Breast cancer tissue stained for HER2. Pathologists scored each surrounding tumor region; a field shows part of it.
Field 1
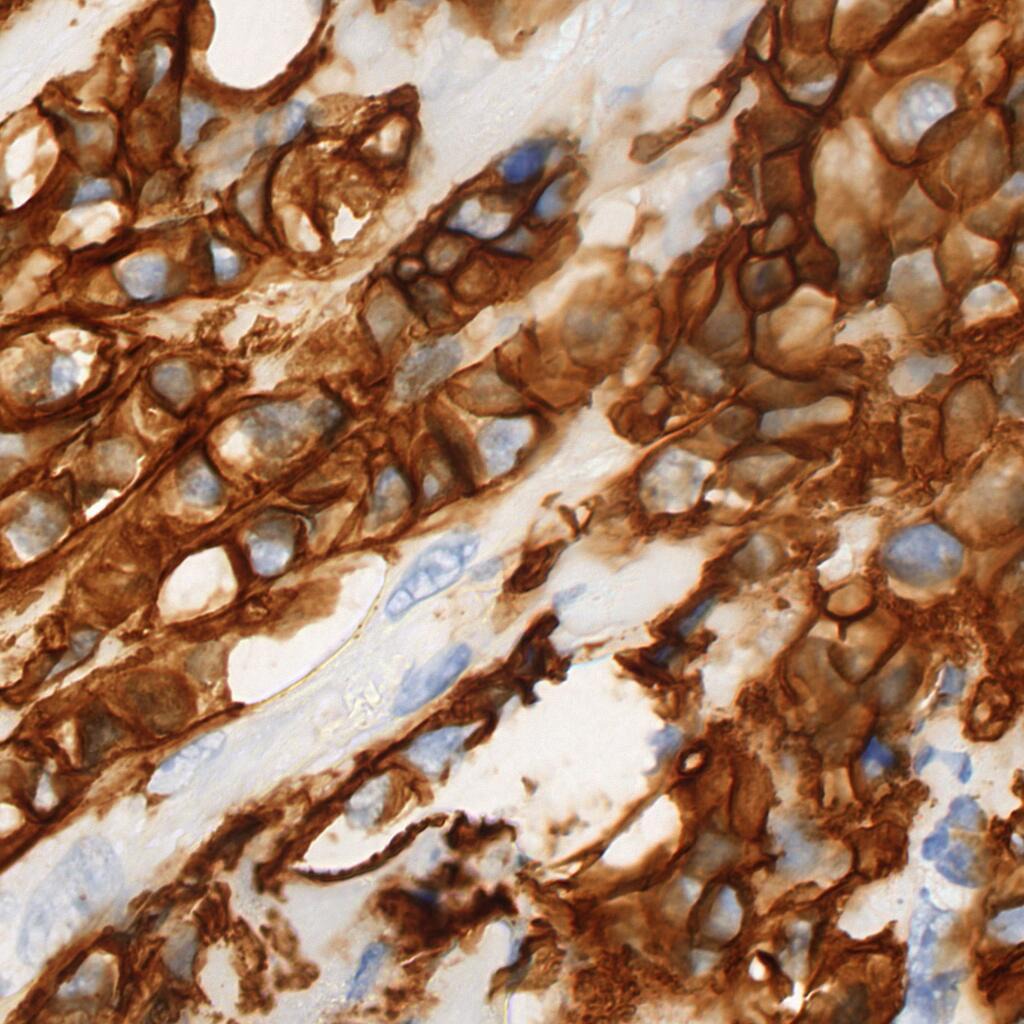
IHC score of the tumor region: 3+
Interpretation: positive
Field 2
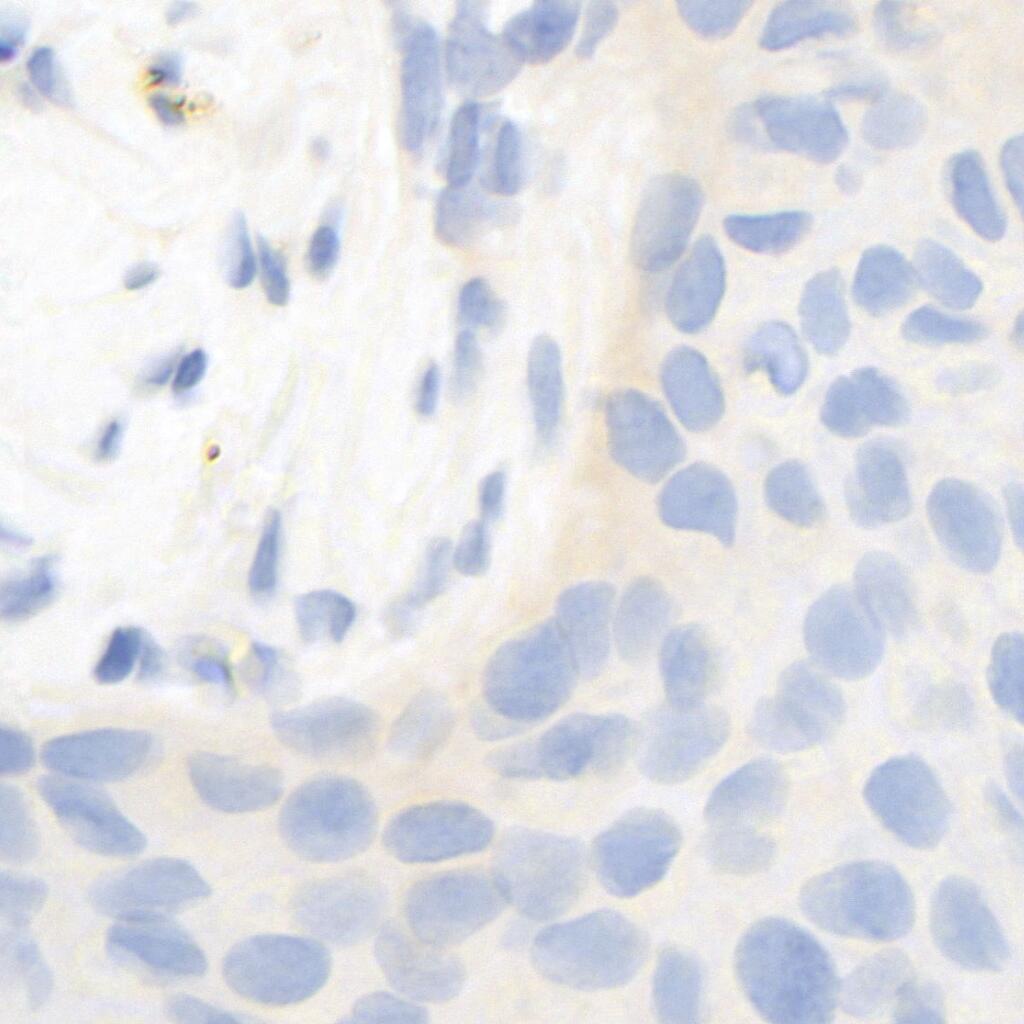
Region's HER2 IHC score: 0
Interpretation: negative
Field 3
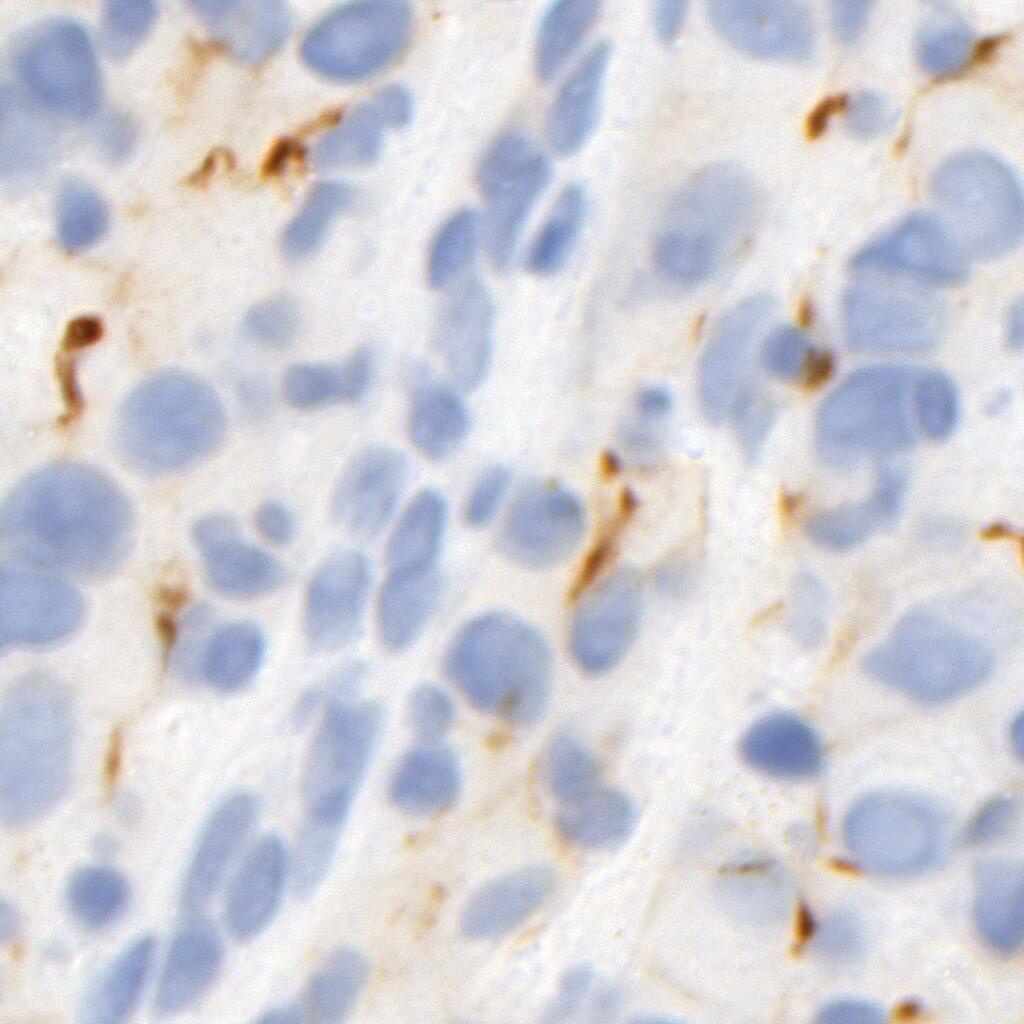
IHC score of the tumor region: 1+
Interpretation: negative
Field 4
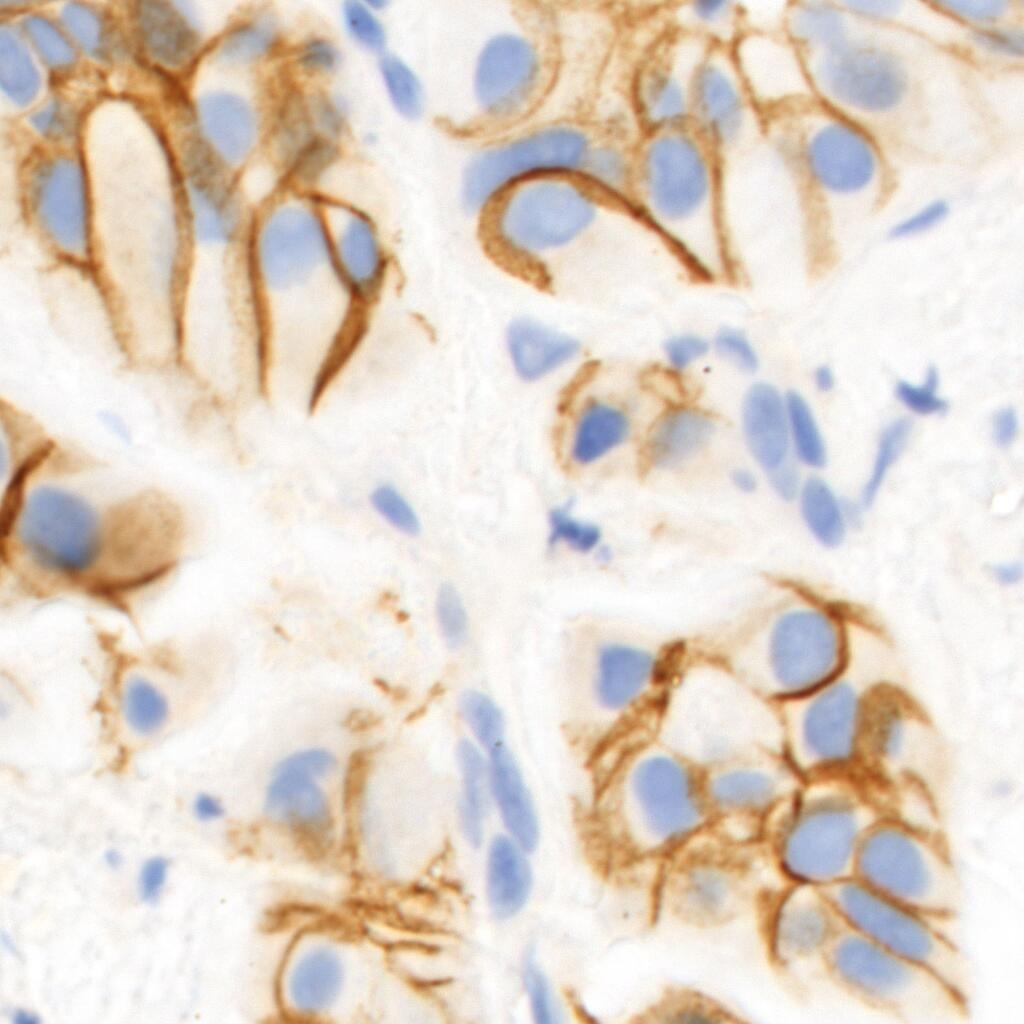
Region's HER2 IHC score: 2+
Interpretation: equivocal